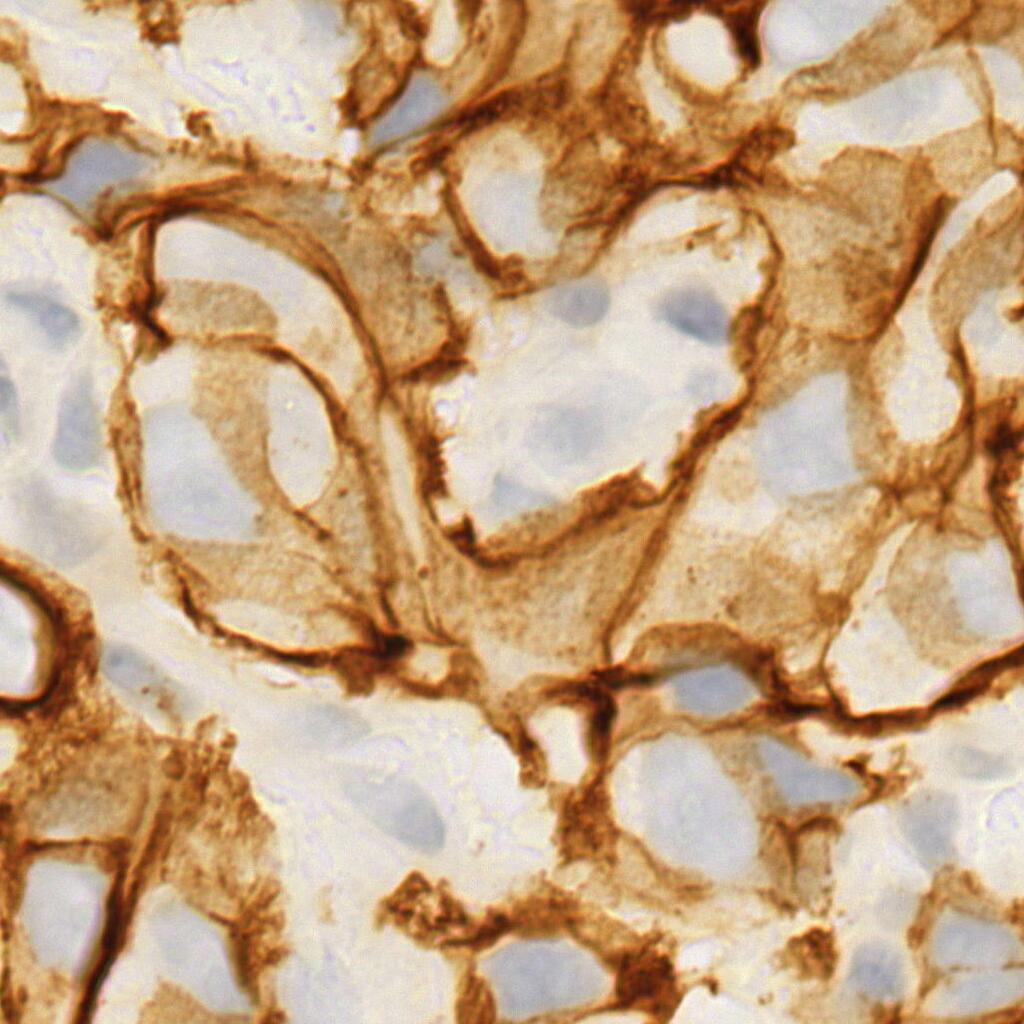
HER2 IHC of a breast tumor.
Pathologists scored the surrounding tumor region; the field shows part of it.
{"region_her2_score": "3+", "interpretation": "positive"}